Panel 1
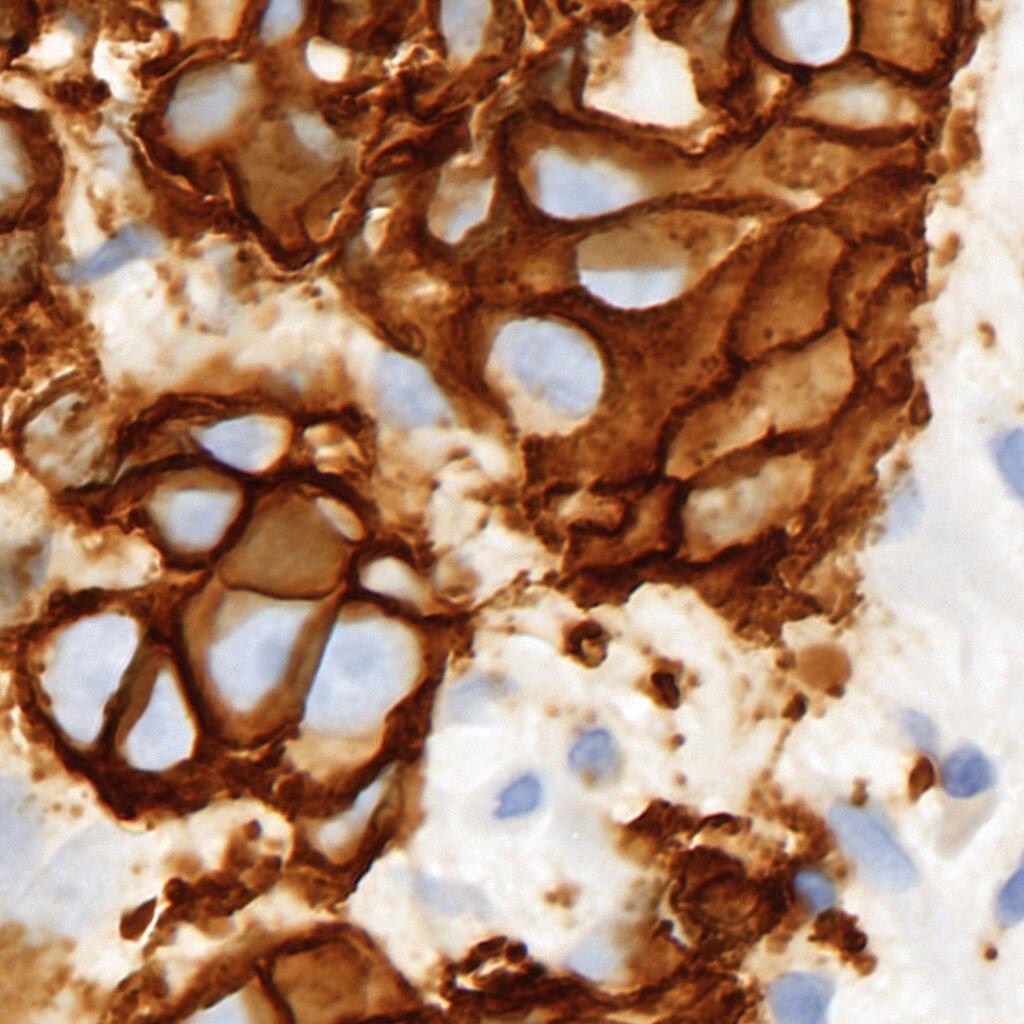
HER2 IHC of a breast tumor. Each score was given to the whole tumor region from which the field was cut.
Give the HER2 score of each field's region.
HER2 score of the region: 3+, positive. This score means intense, complete circumferential membrane staining in over 10% of tumor cells.
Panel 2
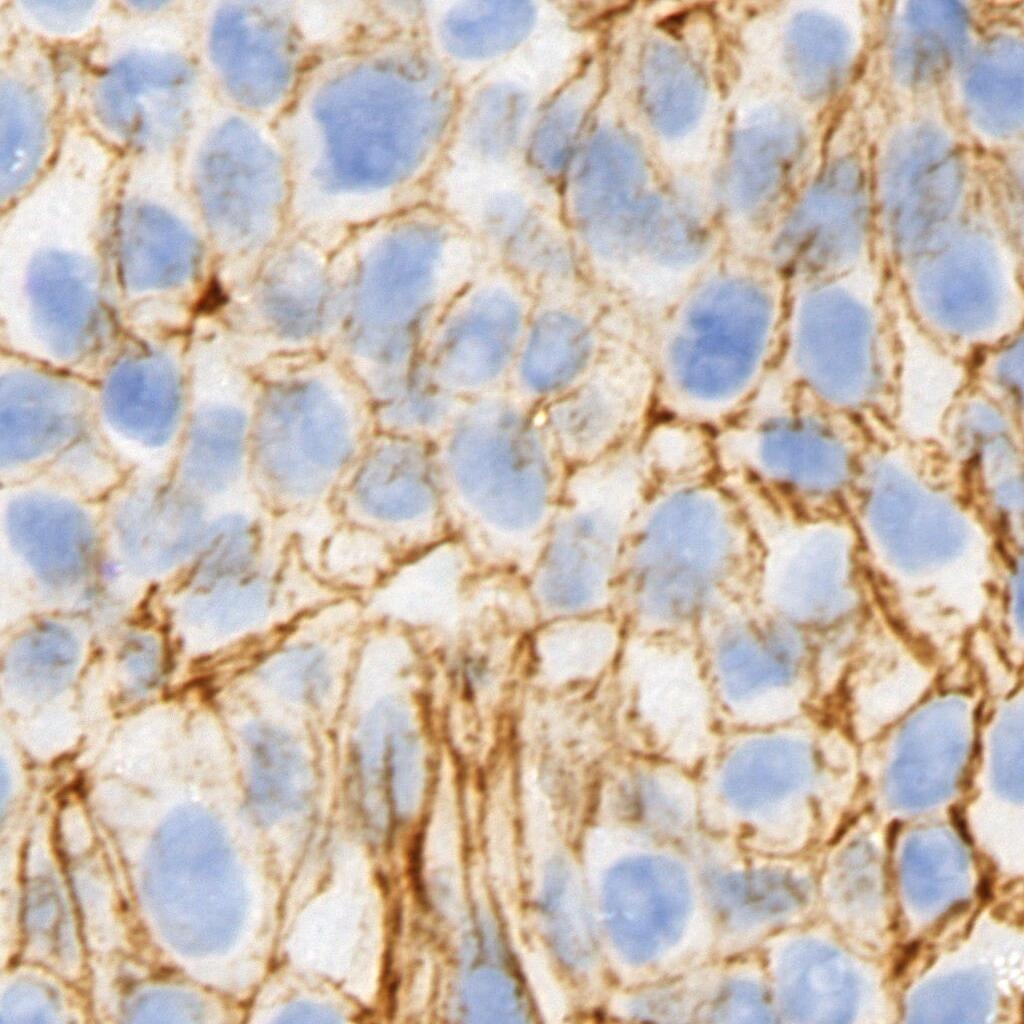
HER2 score of the region: 2+, equivocal. This score means weak to moderate complete membrane staining in more than 10% of tumor cells.
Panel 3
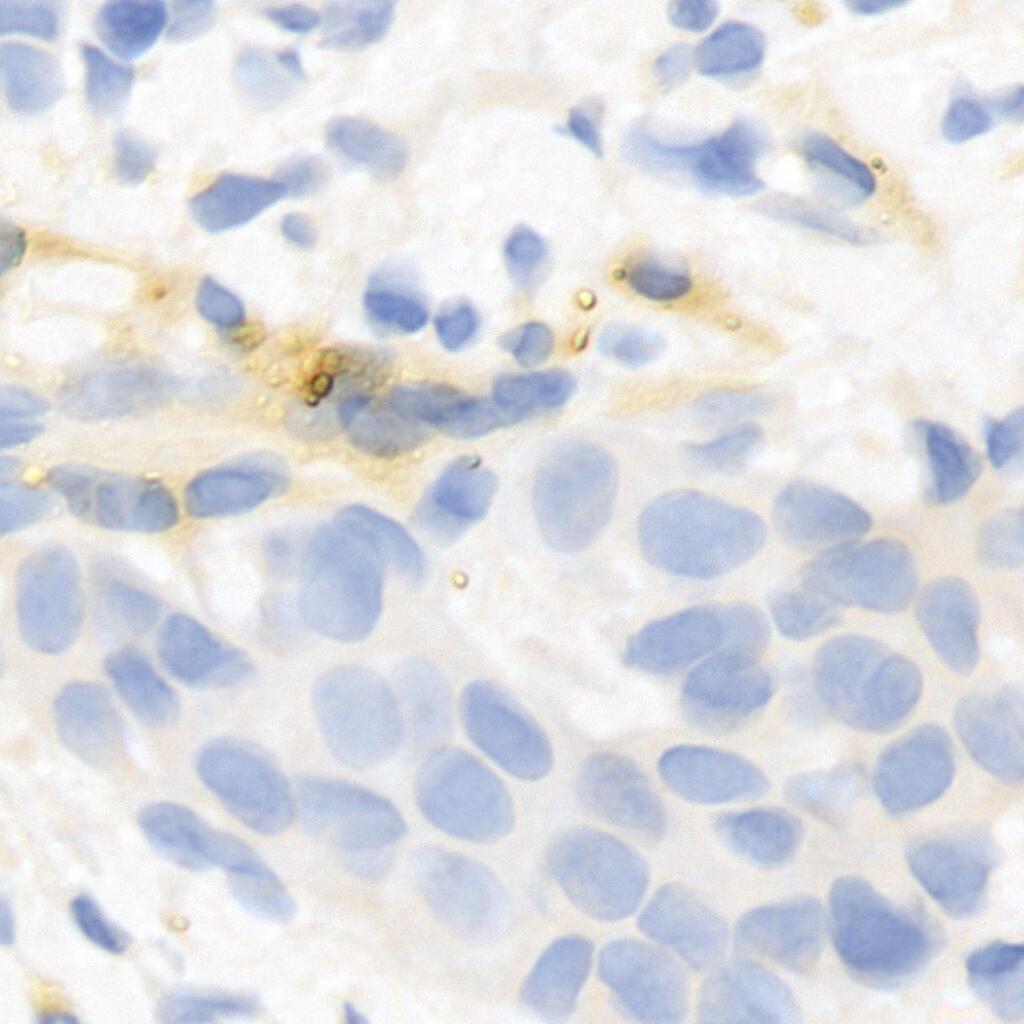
The region scores 0, which is negative.